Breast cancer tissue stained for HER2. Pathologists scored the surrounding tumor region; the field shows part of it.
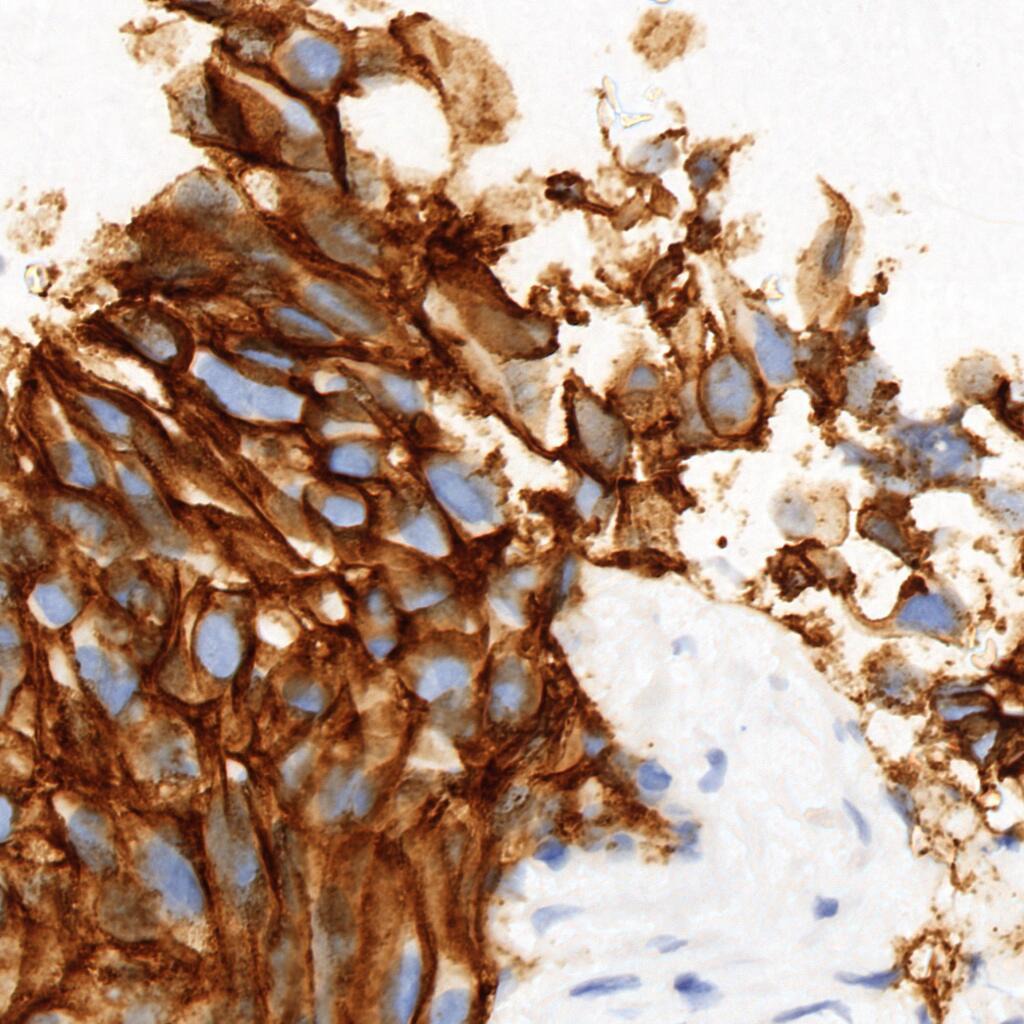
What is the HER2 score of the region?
The region scores 3+, which is positive.